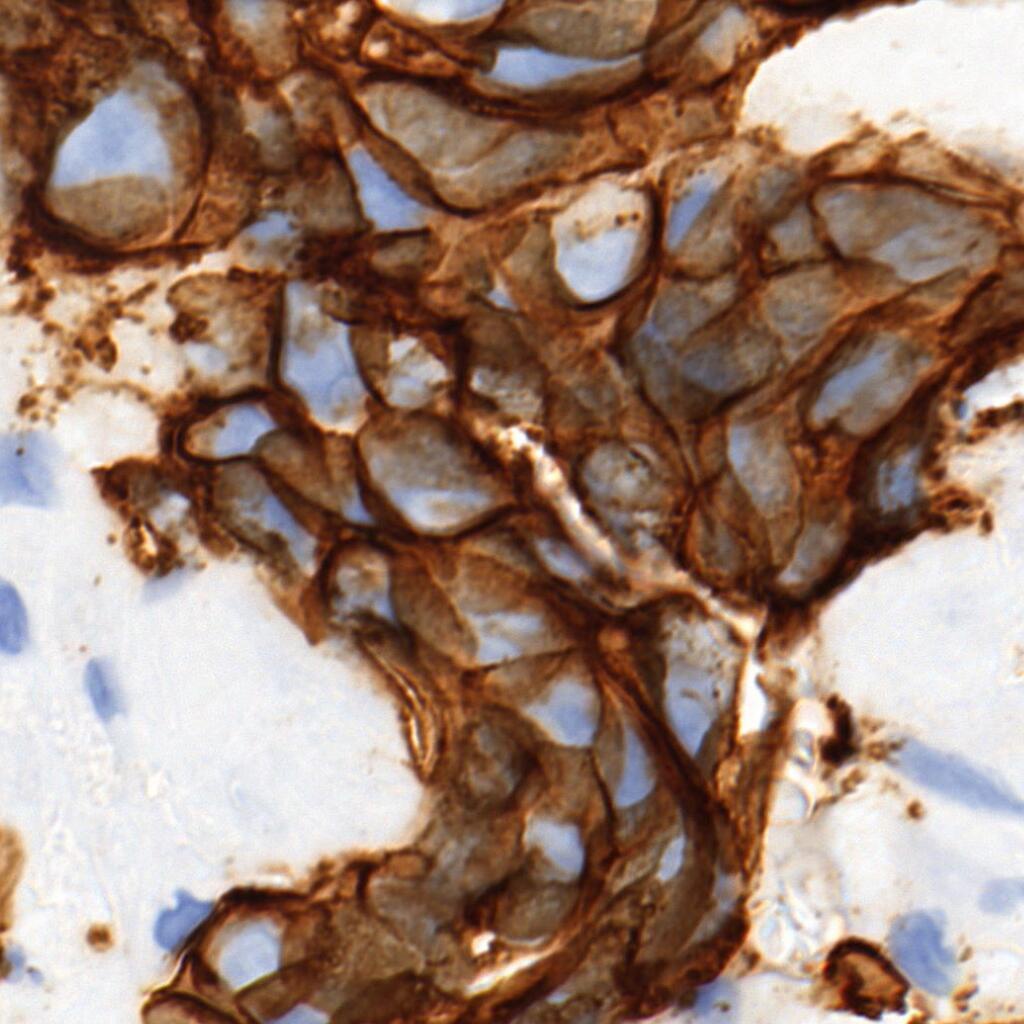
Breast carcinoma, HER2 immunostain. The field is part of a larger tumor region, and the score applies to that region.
HER2 score of the region: 3+
Interpretation: positive